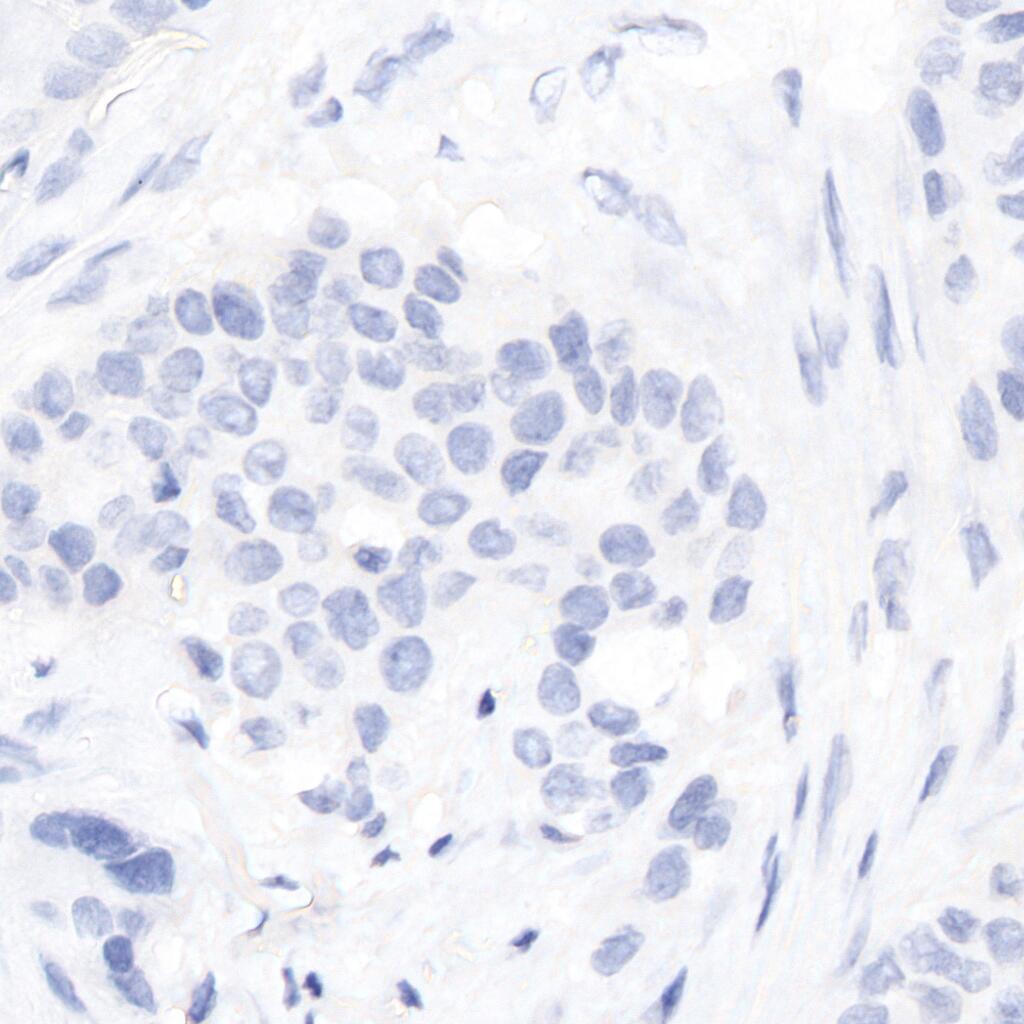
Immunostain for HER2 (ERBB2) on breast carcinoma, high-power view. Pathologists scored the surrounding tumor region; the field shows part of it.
The region is negative for HER2 by immunohistochemistry (score 0).